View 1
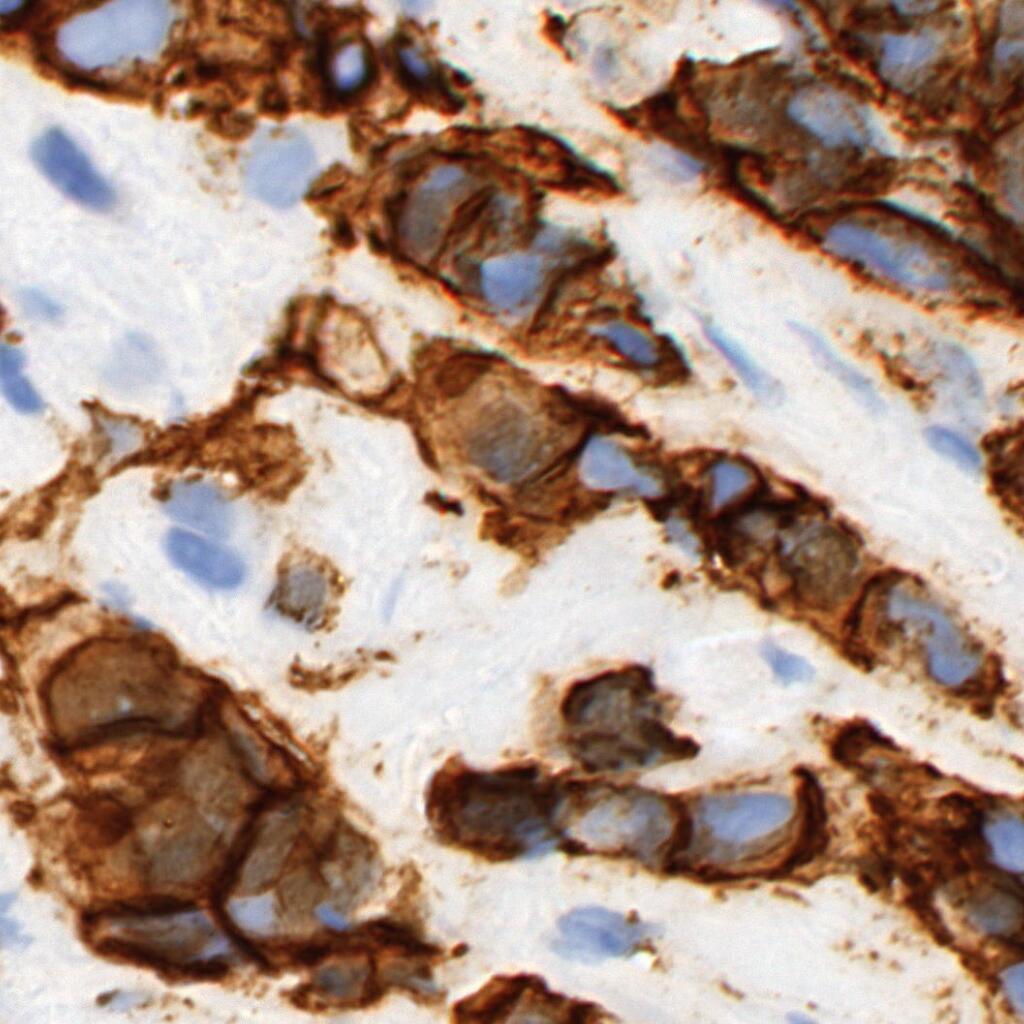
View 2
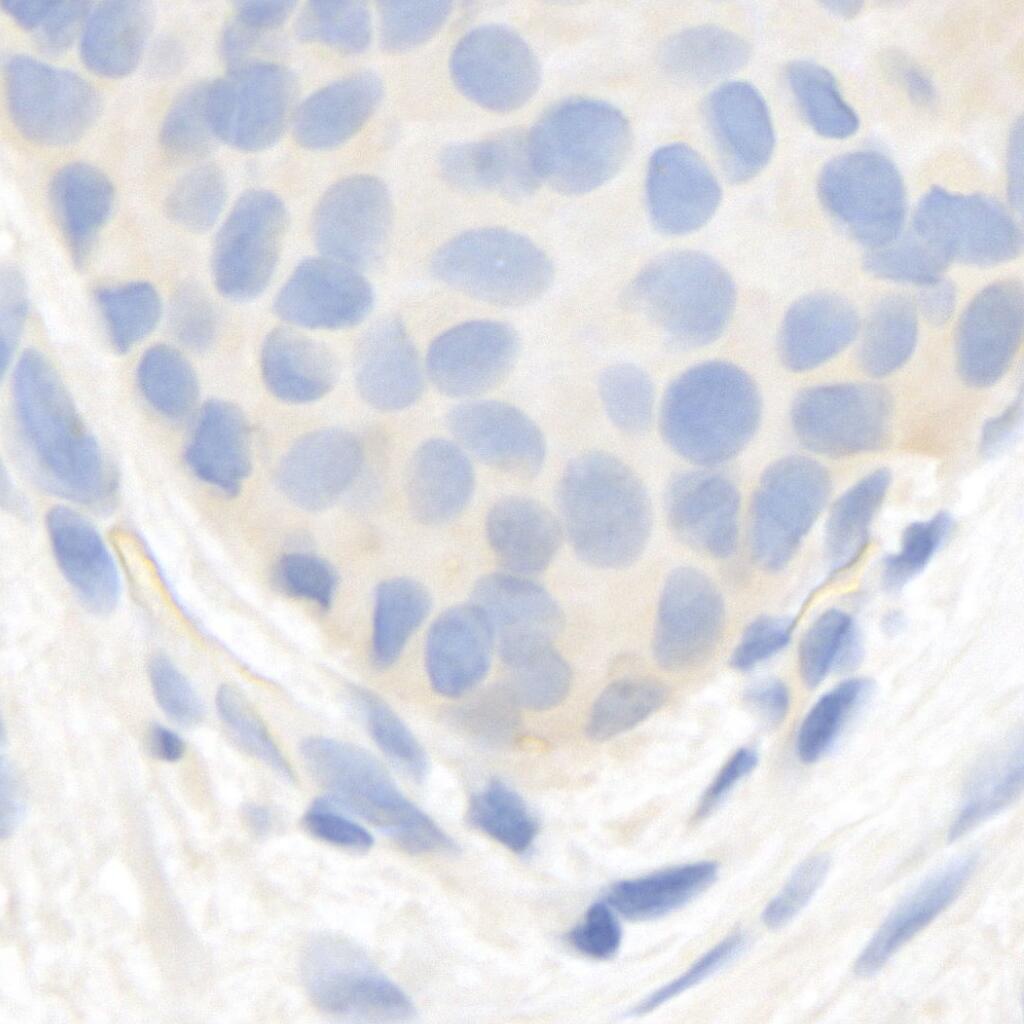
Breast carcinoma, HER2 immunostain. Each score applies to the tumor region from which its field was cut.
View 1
IHC score of the tumor region: 3+
Interpretation: positive
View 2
Region's HER2 IHC score: 0
Interpretation: negative